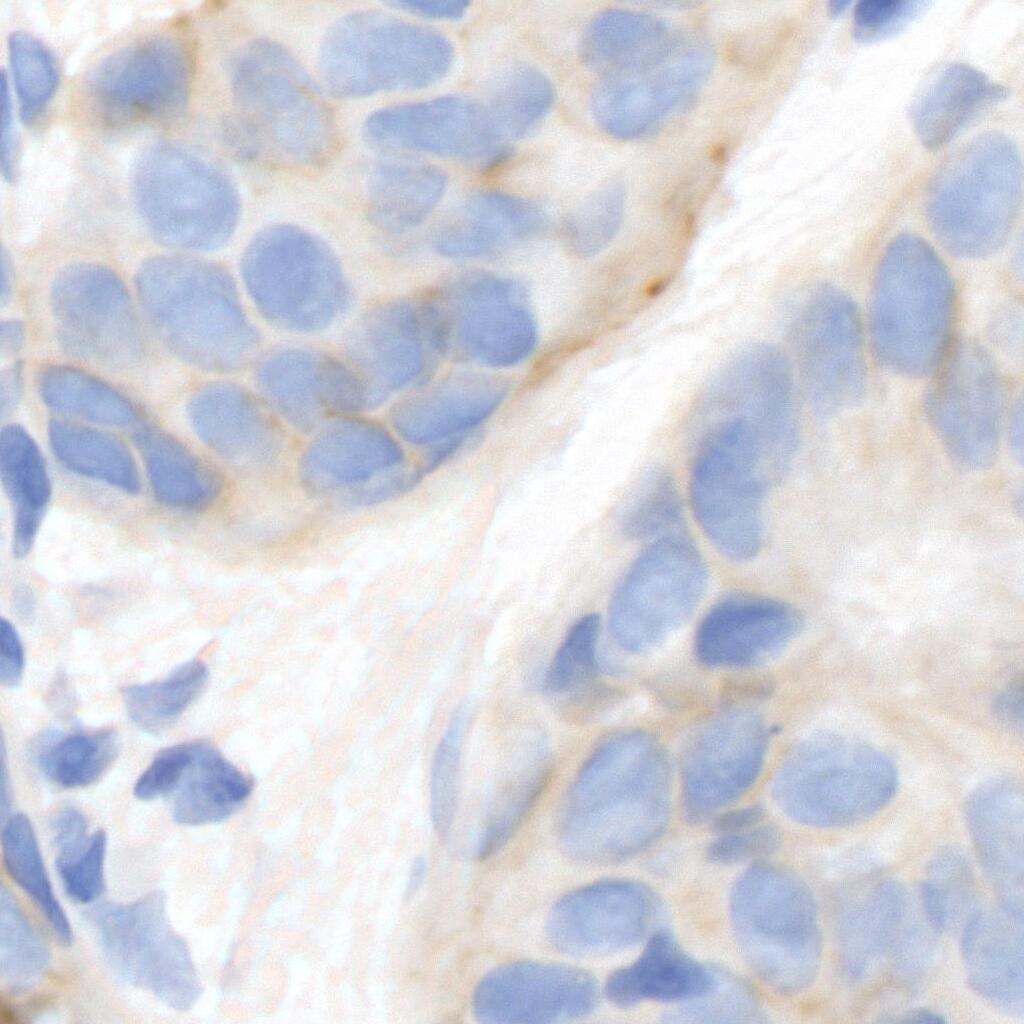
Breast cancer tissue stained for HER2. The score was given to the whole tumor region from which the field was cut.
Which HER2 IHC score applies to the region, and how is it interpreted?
IHC score of the tumor region: 1+, negative. This score means faint or weak, incomplete membrane staining.